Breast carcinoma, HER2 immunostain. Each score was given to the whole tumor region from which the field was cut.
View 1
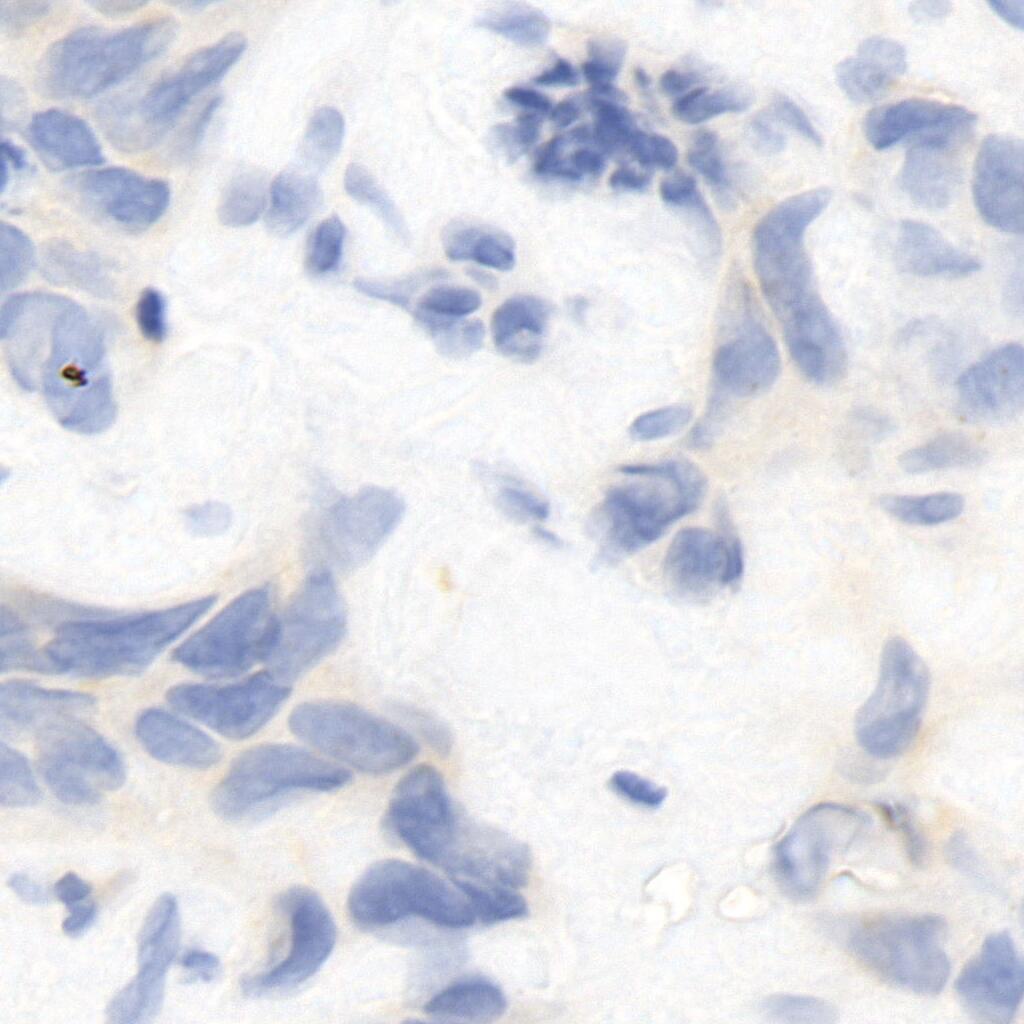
Region's HER2 IHC score: 0, negative. One field does not decide a patient's score, which is read over all tumor cells in the specimen.
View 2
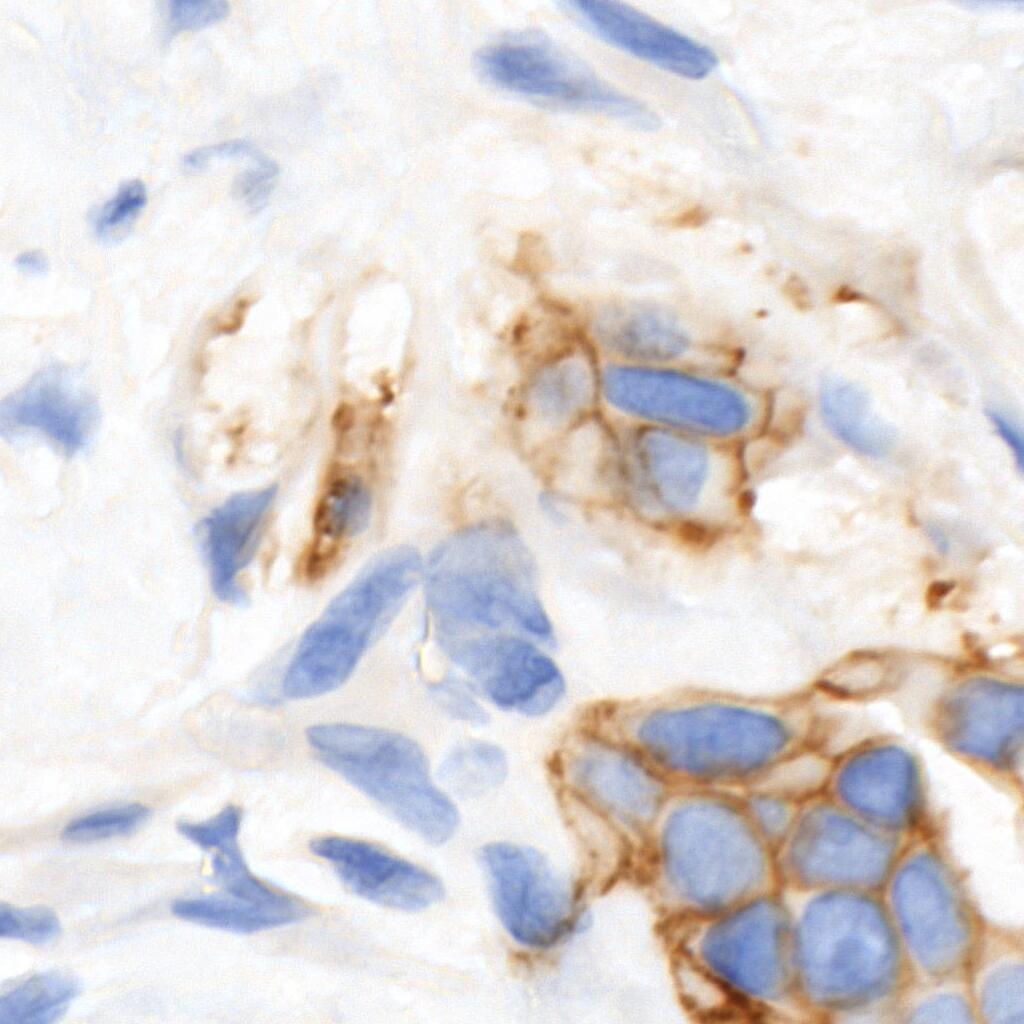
Region's HER2 IHC score: 2+, equivocal.
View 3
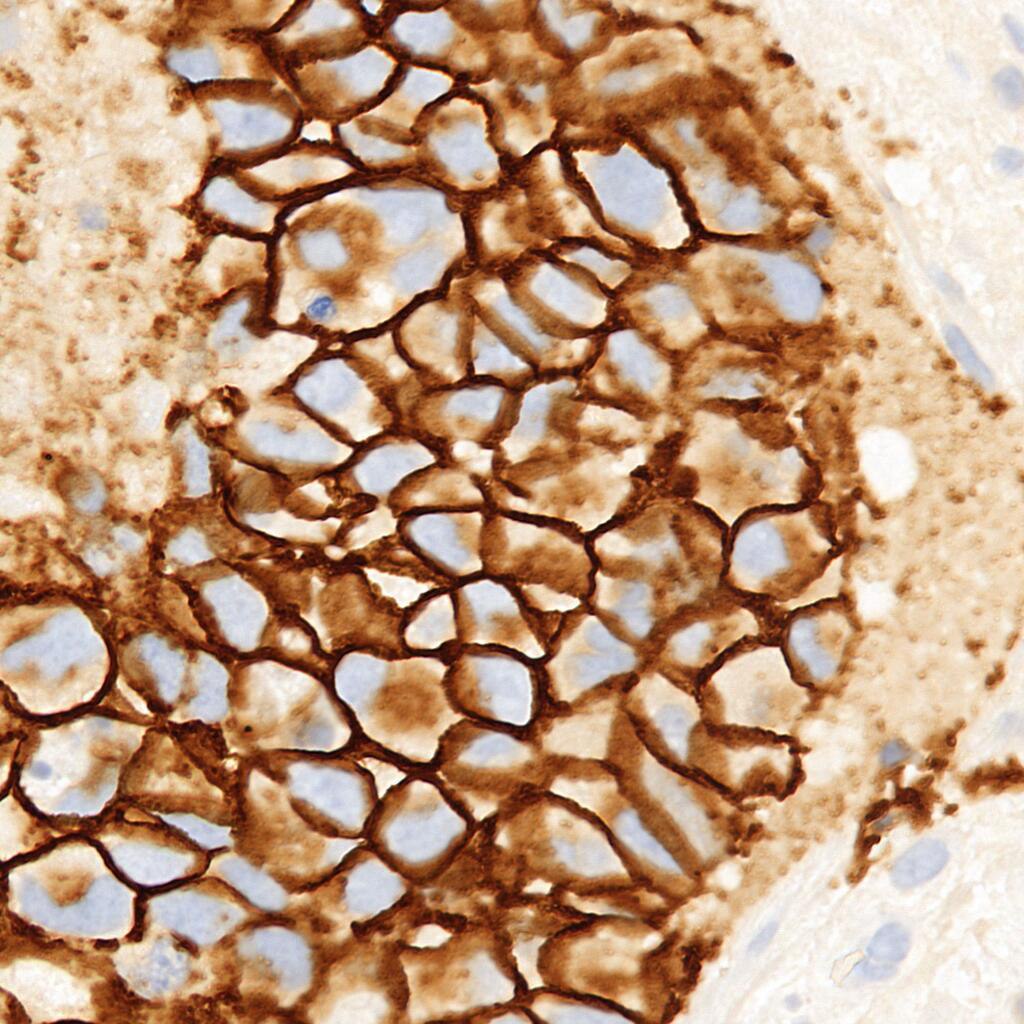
The region scores 3+, a score defined as intense, complete circumferential membrane staining in over 10% of tumor cells. The result is positive.